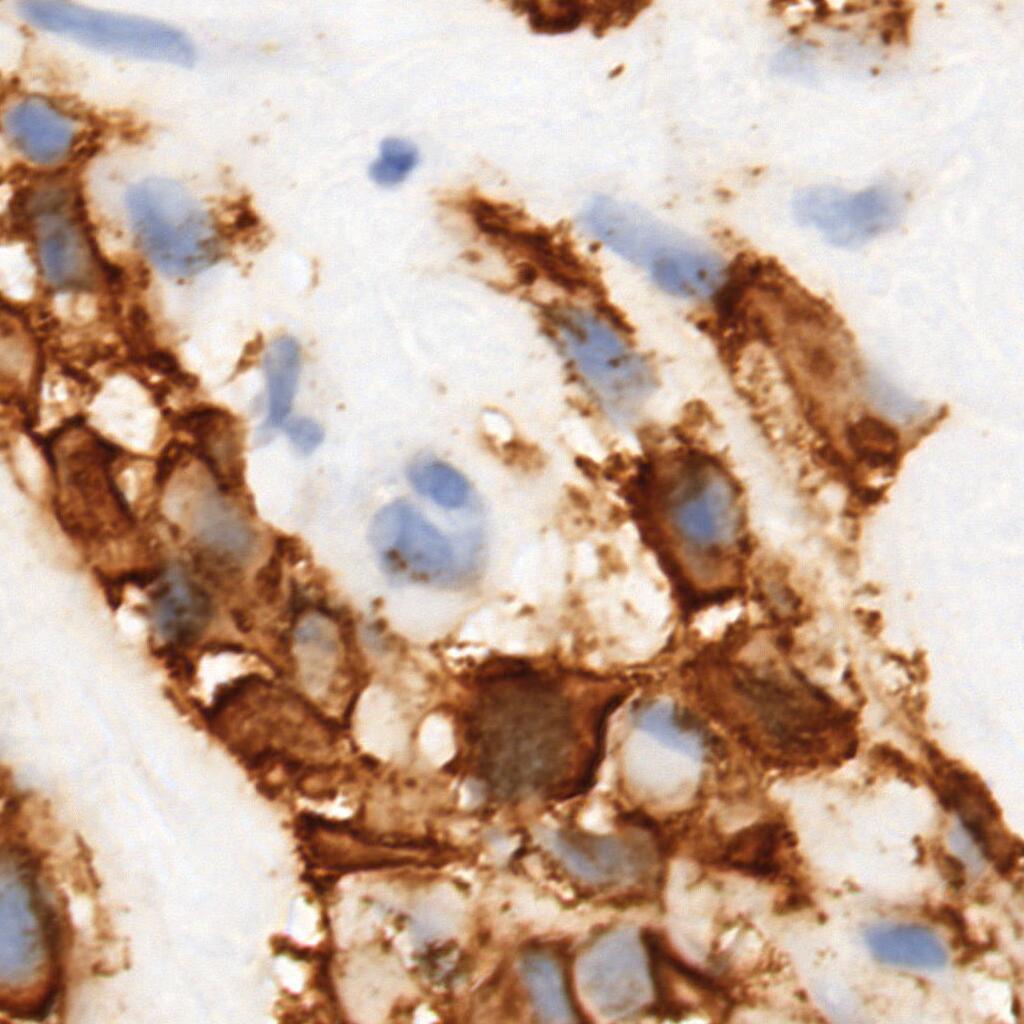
Immunostain for HER2 (ERBB2) on breast carcinoma, high-power view.
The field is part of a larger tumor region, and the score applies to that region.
Region's HER2 IHC score: 3+
Interpretation: positive